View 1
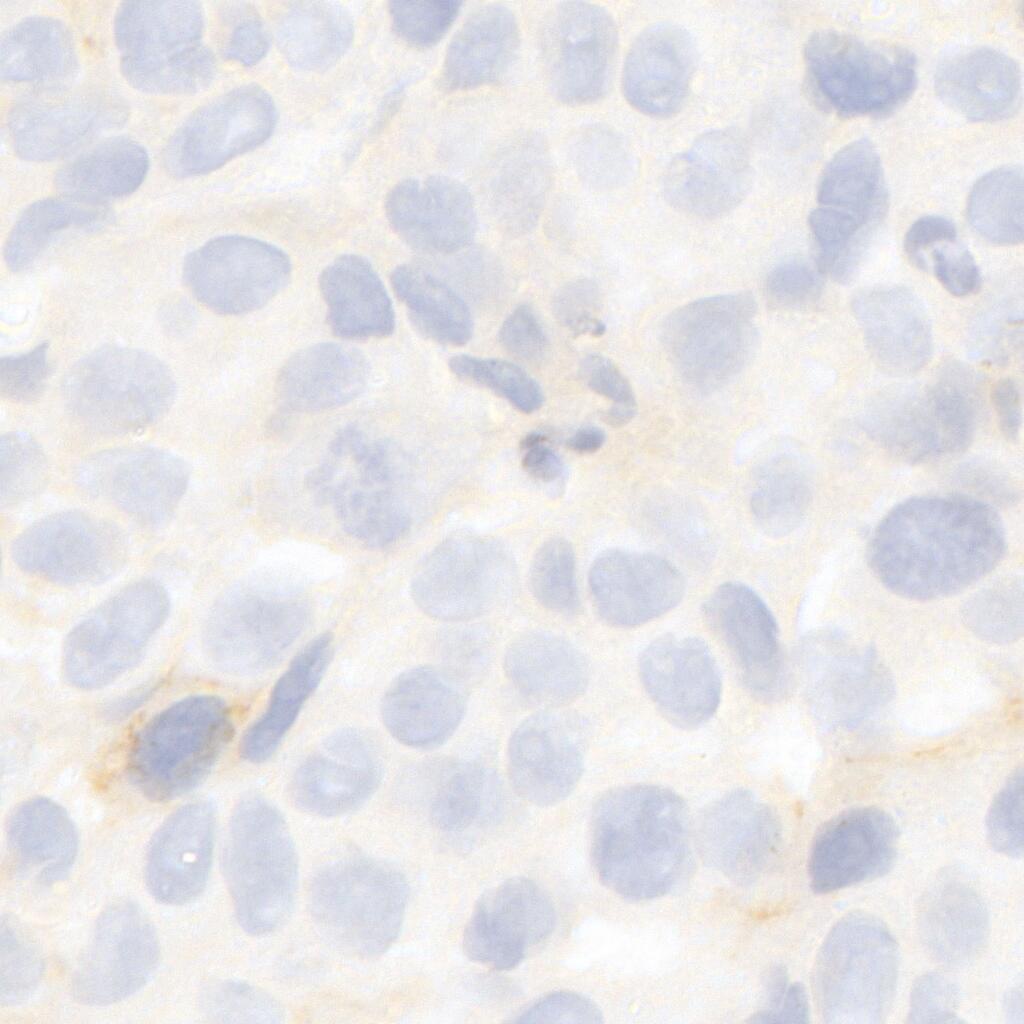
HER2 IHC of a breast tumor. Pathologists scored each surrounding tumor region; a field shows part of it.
{"region_her2_ihc_score": "0", "interpretation": "negative"}
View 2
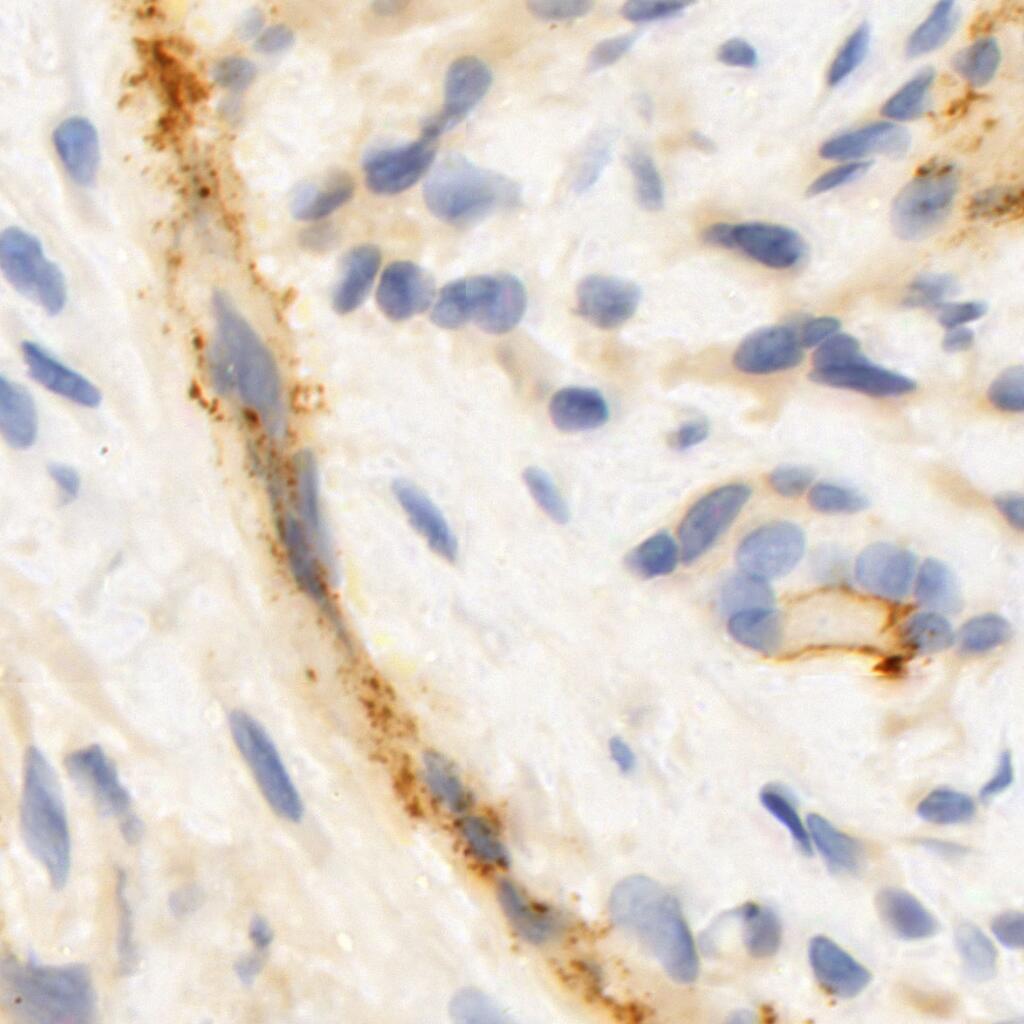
{"region_her2_score": "1+", "interpretation": "negative"}